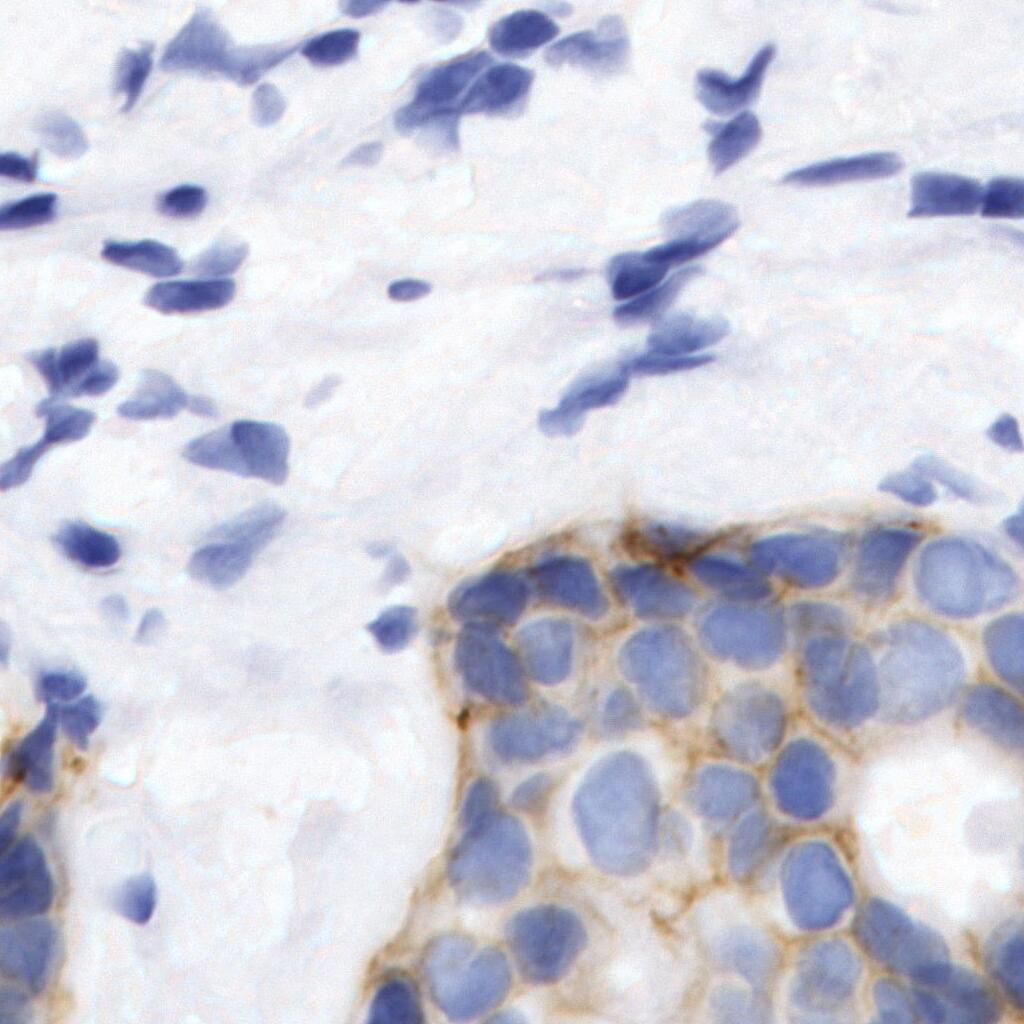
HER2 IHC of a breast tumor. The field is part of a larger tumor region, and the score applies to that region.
HER2 score of the region: 1+
Interpretation: negative